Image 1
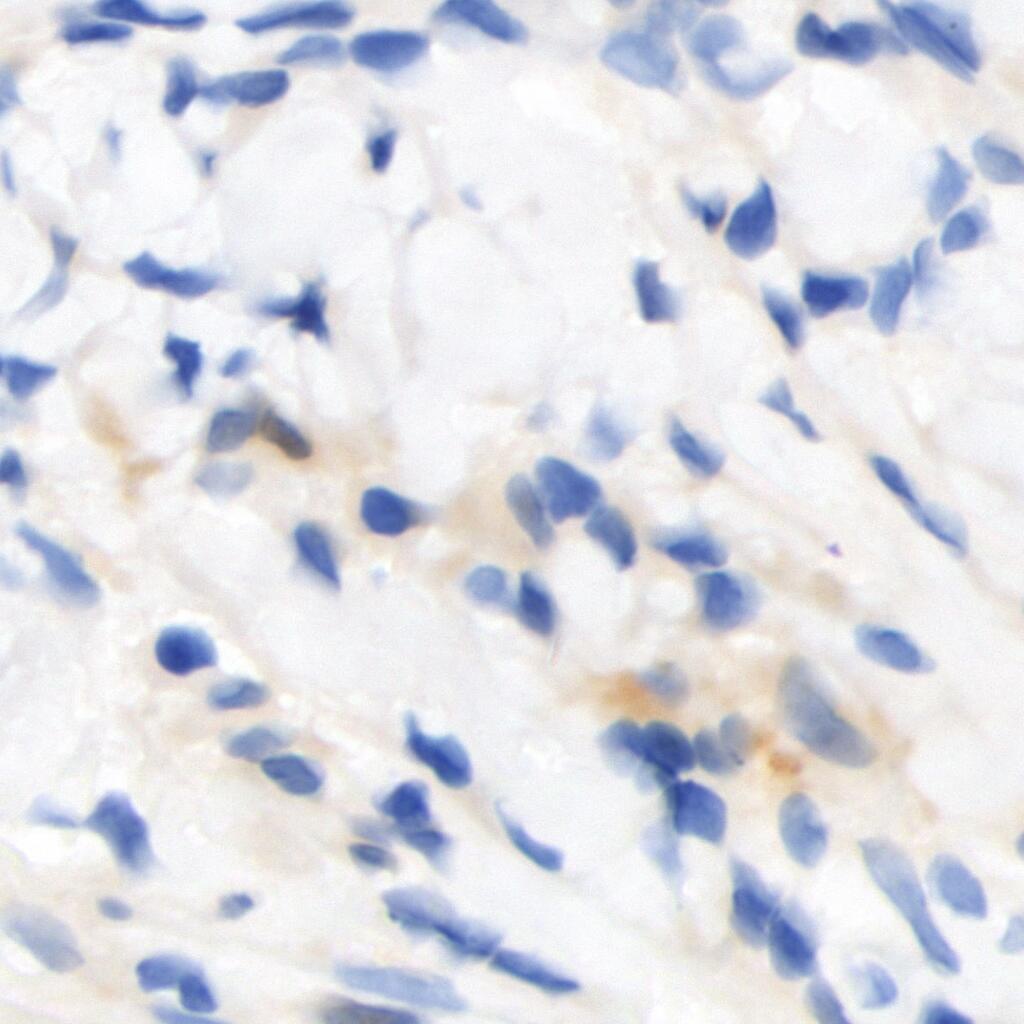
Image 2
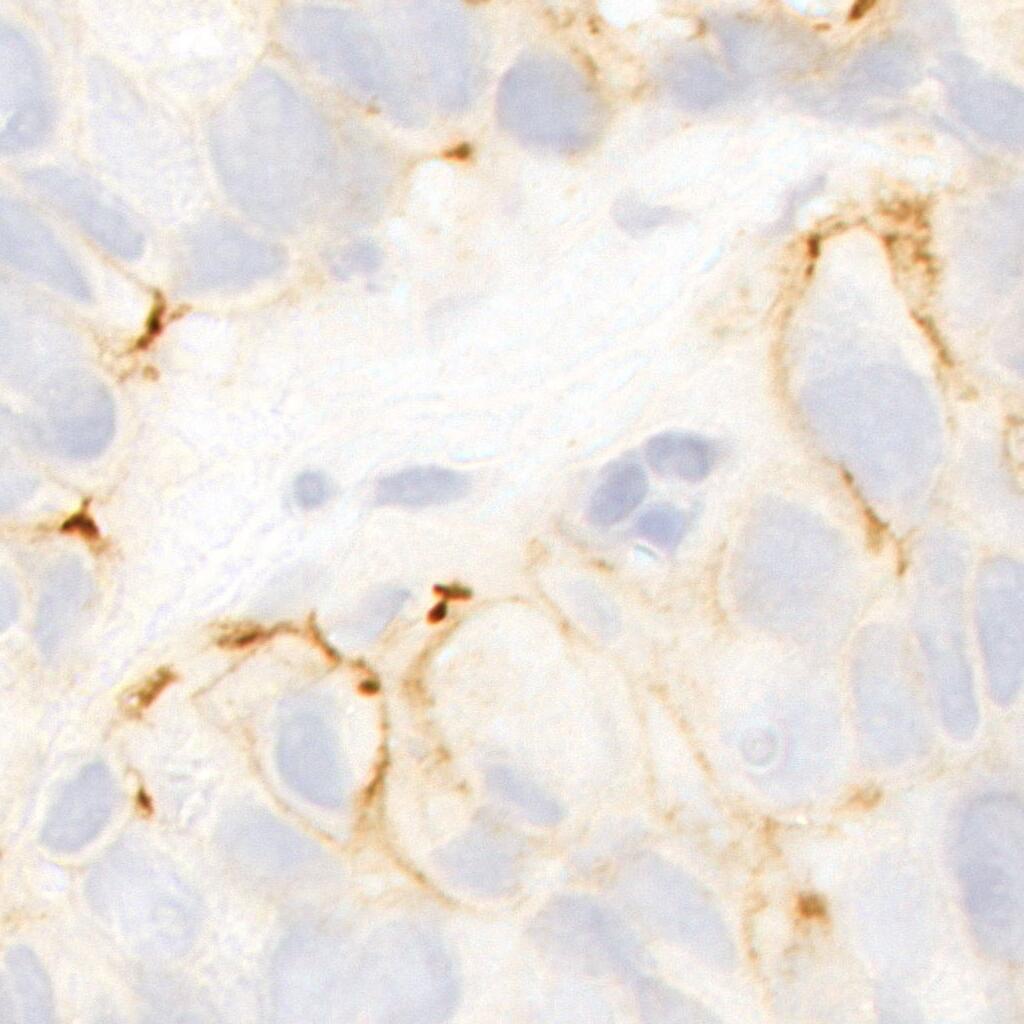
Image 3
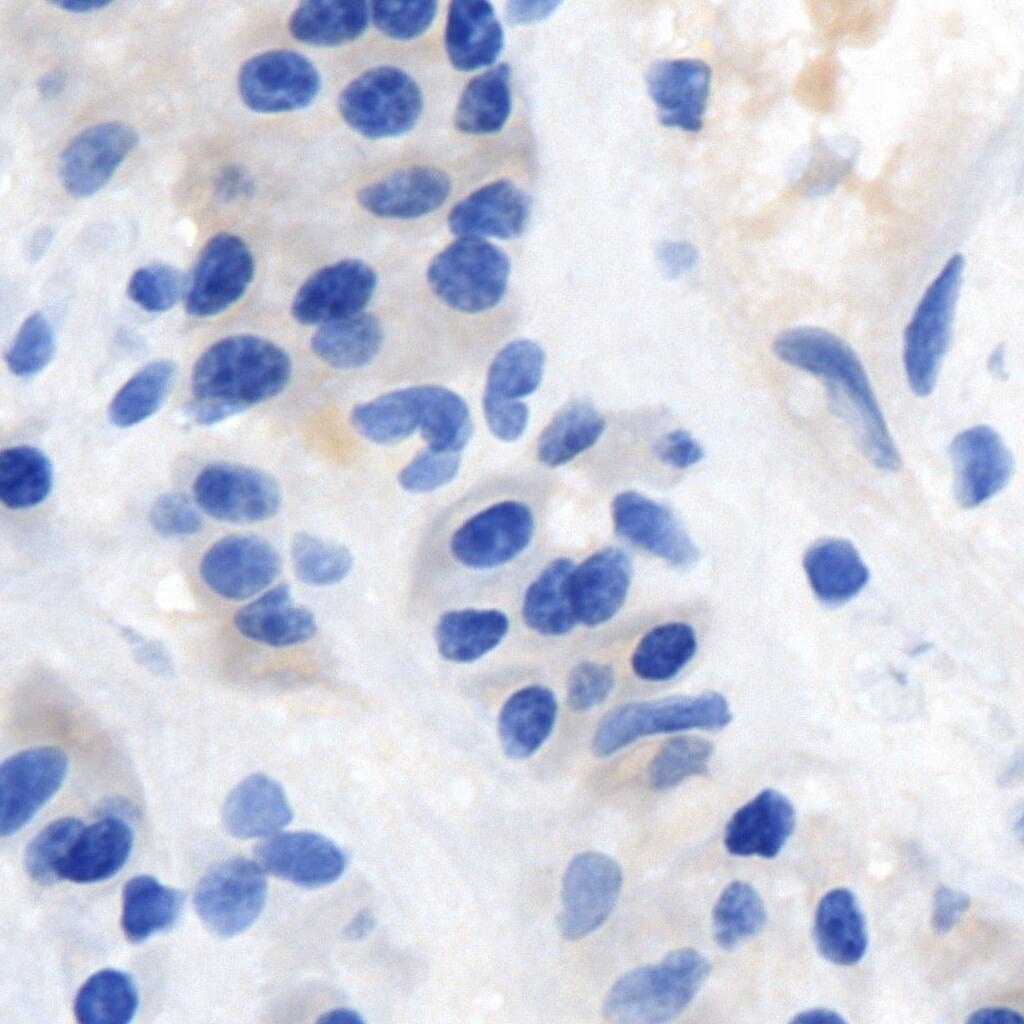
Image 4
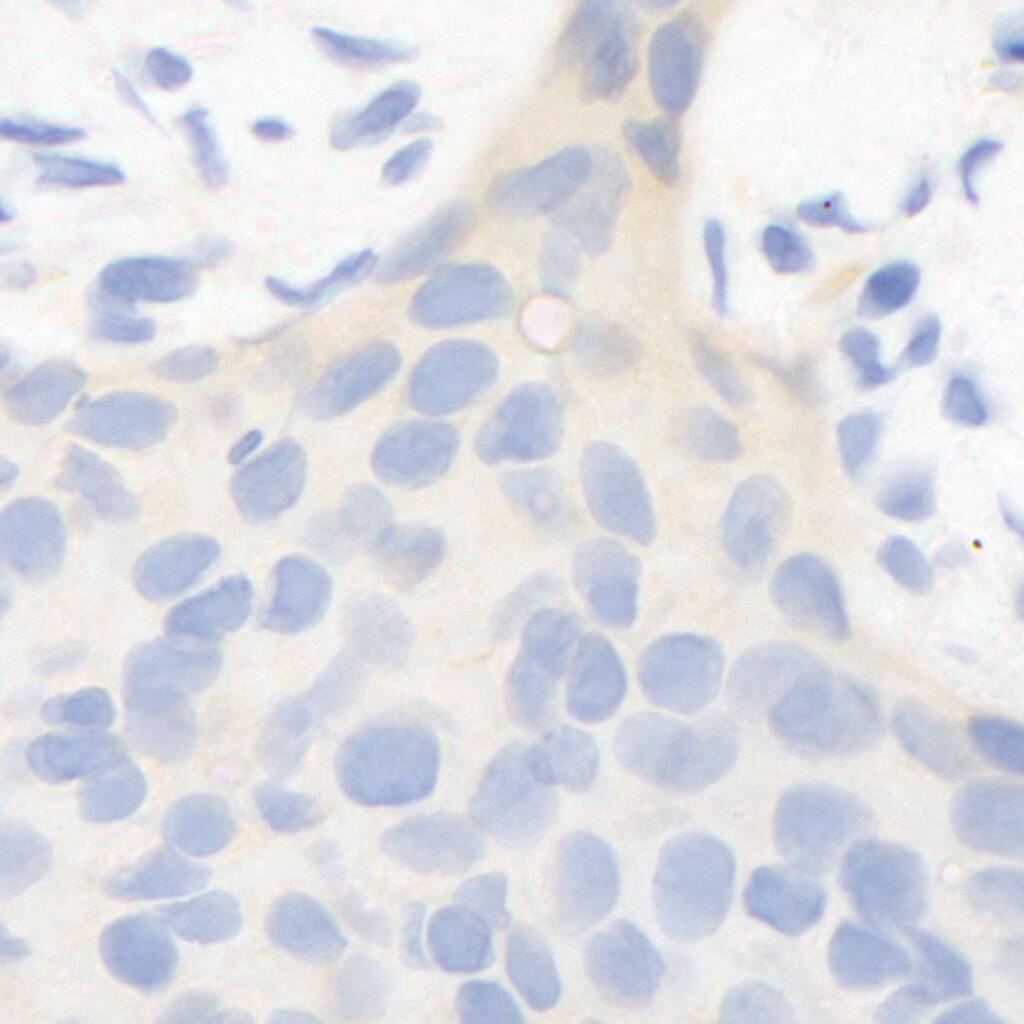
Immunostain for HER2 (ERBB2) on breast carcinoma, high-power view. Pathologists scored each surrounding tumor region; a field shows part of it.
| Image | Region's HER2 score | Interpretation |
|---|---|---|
| 1 | 0 | negative |
| 2 | 1+ | negative |
| 3 | 0 | negative |
| 4 | 0 | negative |